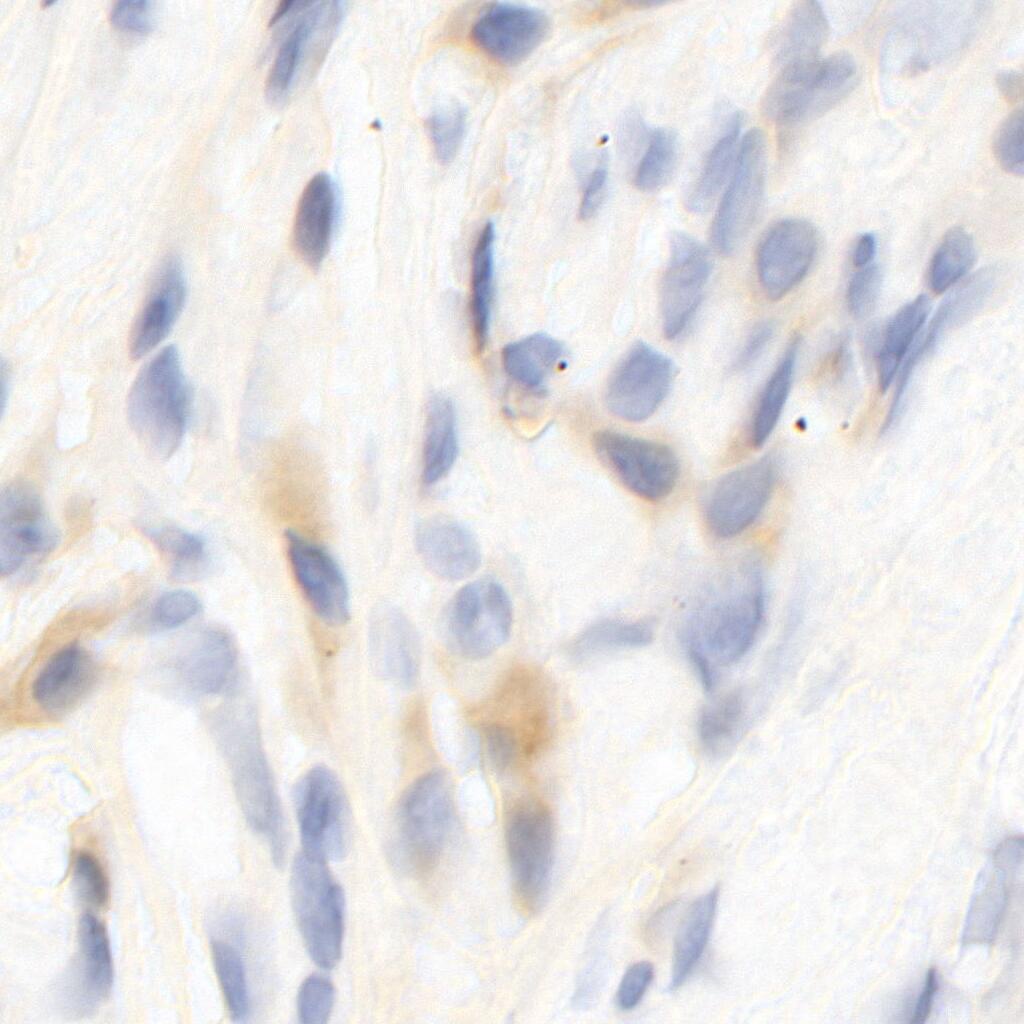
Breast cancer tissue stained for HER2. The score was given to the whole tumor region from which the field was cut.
IHC score of the tumor region: 0
Interpretation: negative